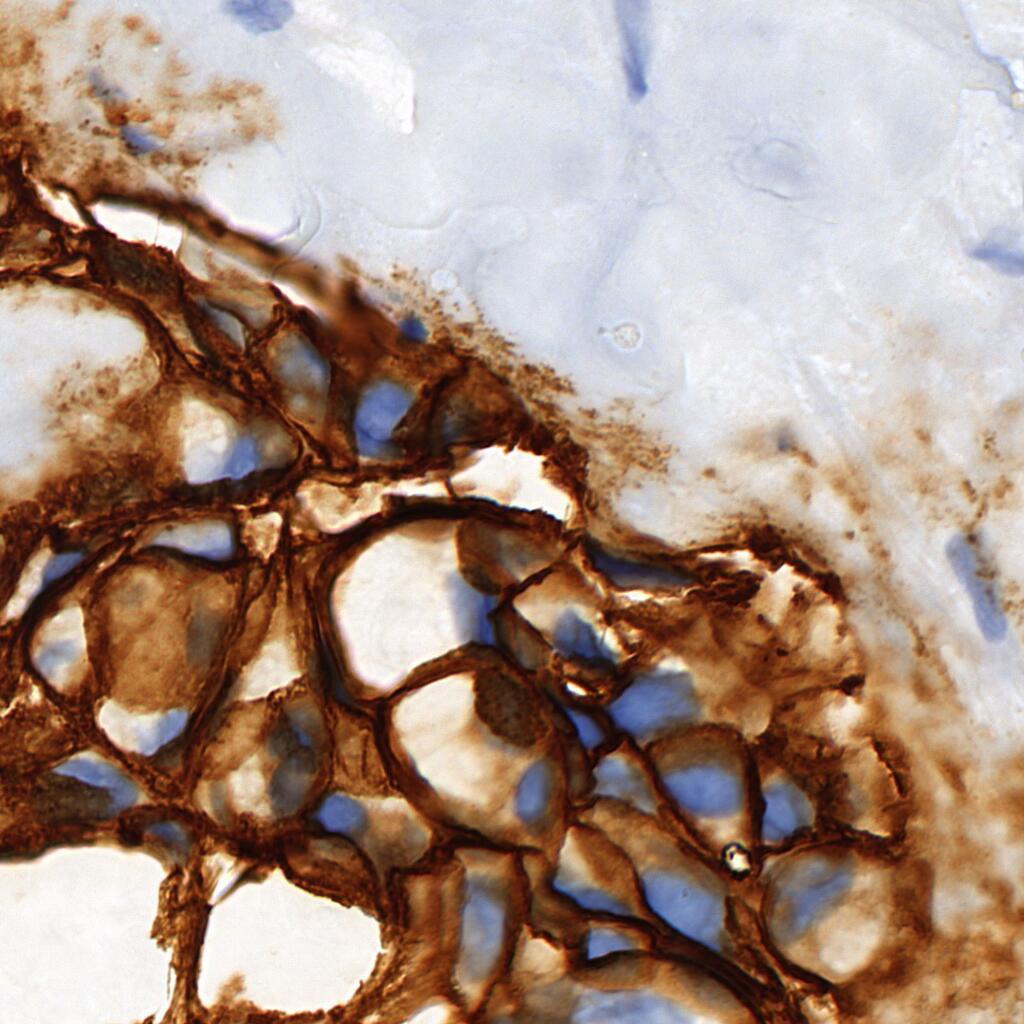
Breast carcinoma, HER2 immunostain.
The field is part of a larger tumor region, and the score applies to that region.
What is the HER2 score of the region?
IHC score of the tumor region: 3+, positive.